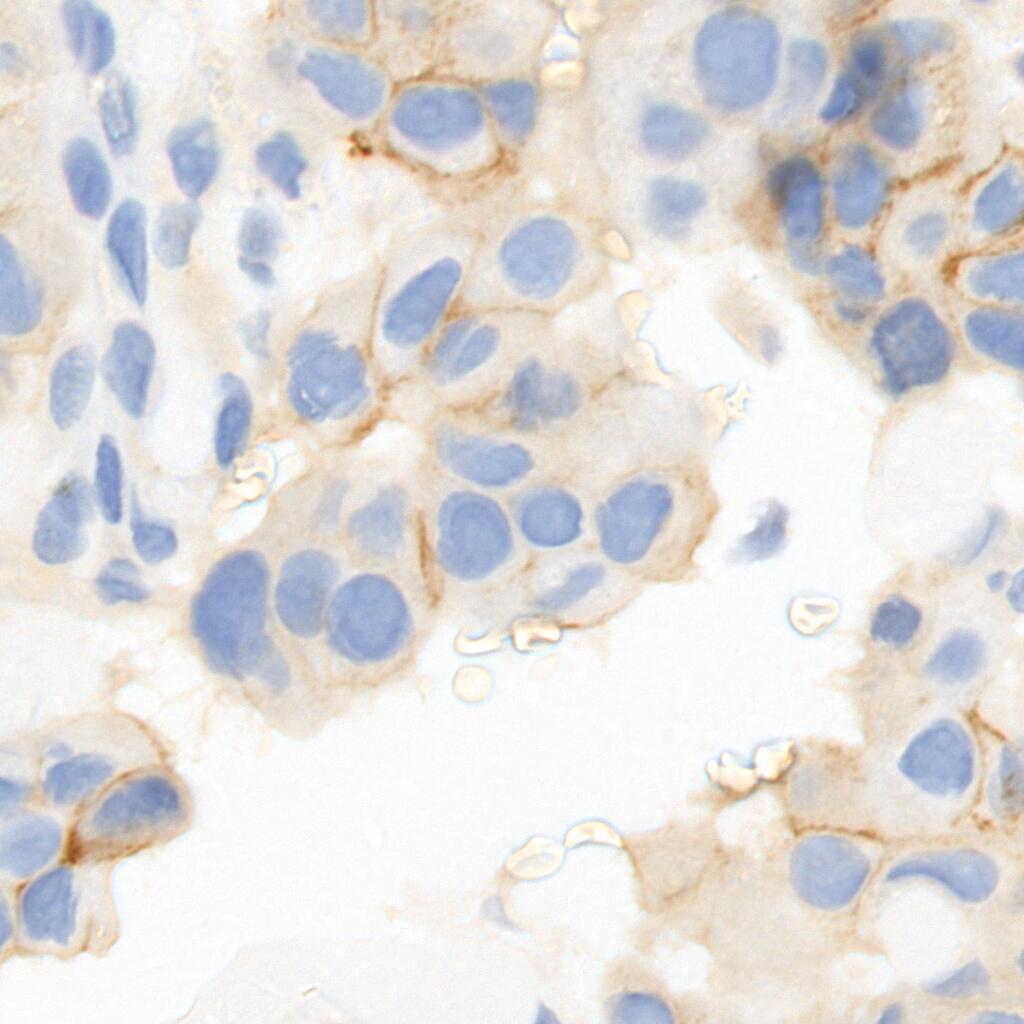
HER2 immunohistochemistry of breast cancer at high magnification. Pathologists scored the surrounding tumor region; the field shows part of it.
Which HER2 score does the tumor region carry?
Region's HER2 IHC score: 1+, negative.